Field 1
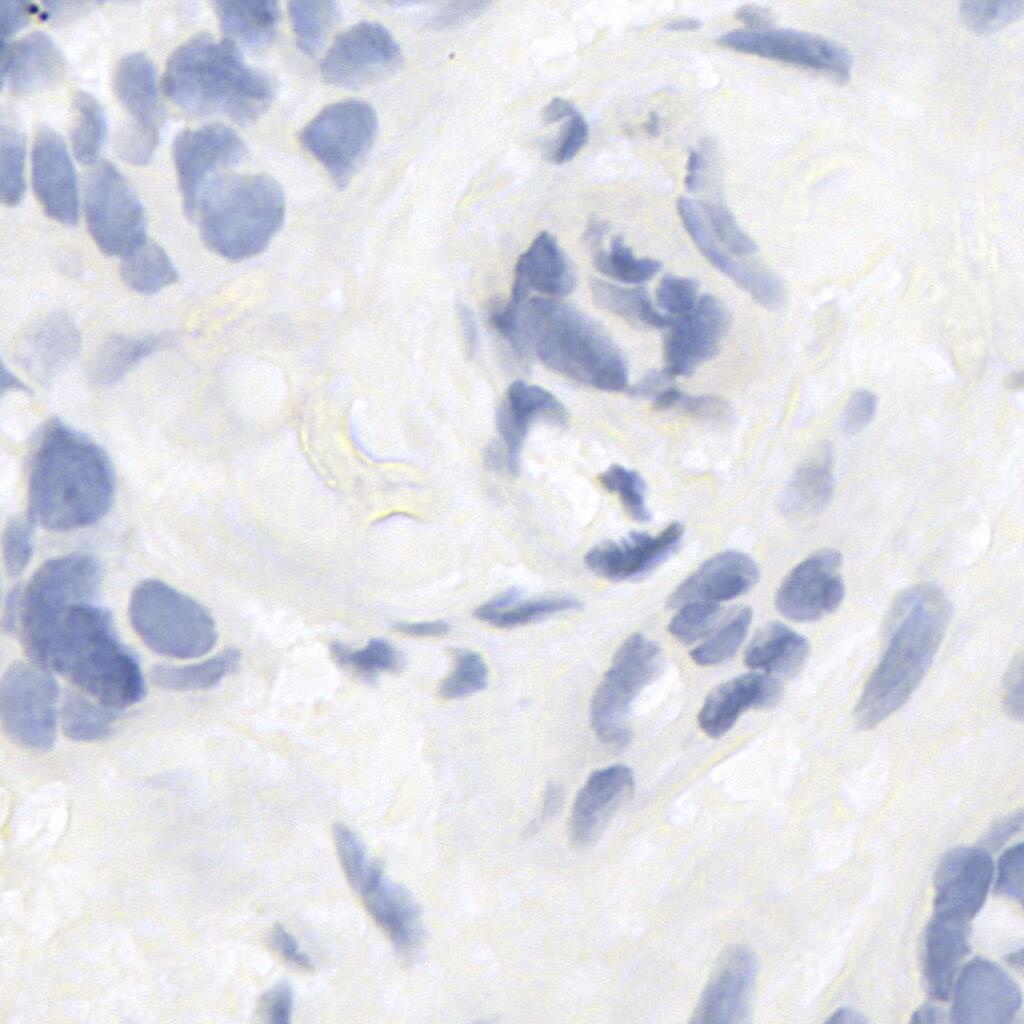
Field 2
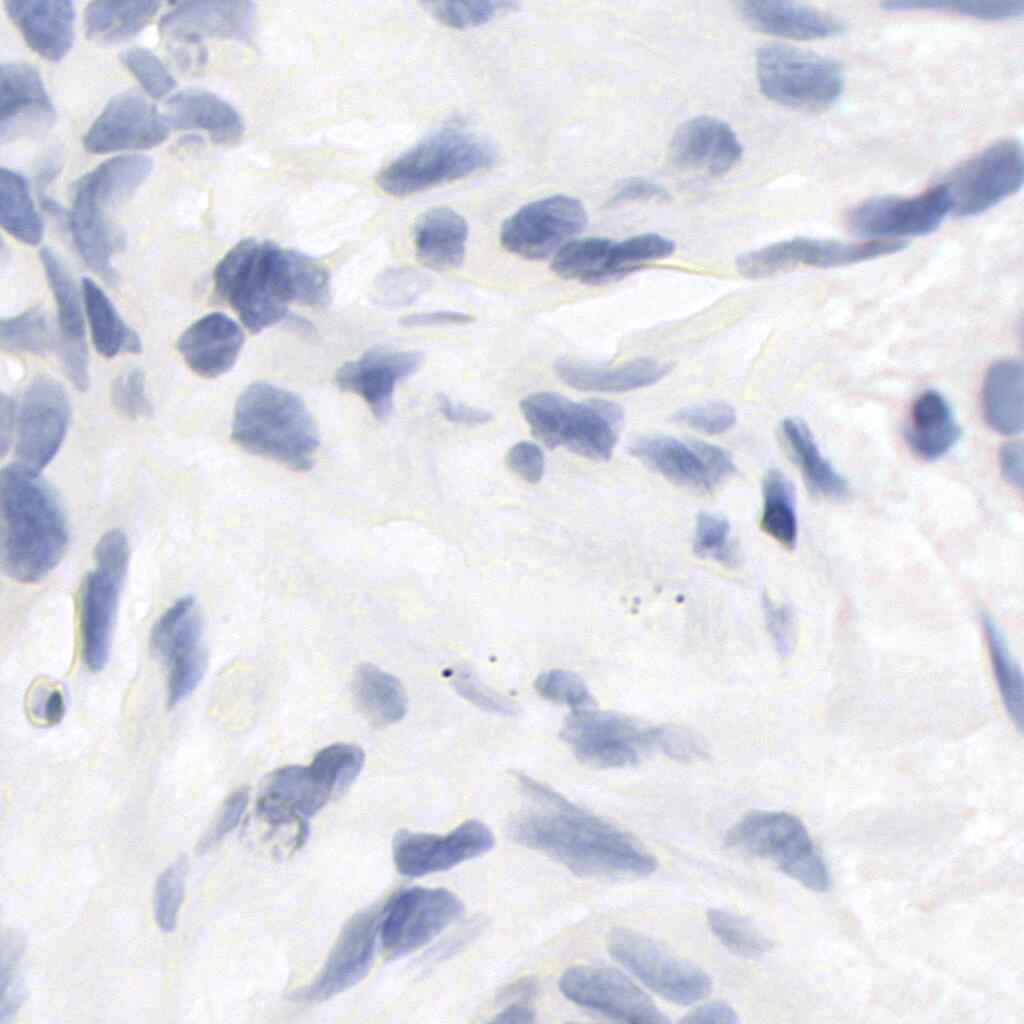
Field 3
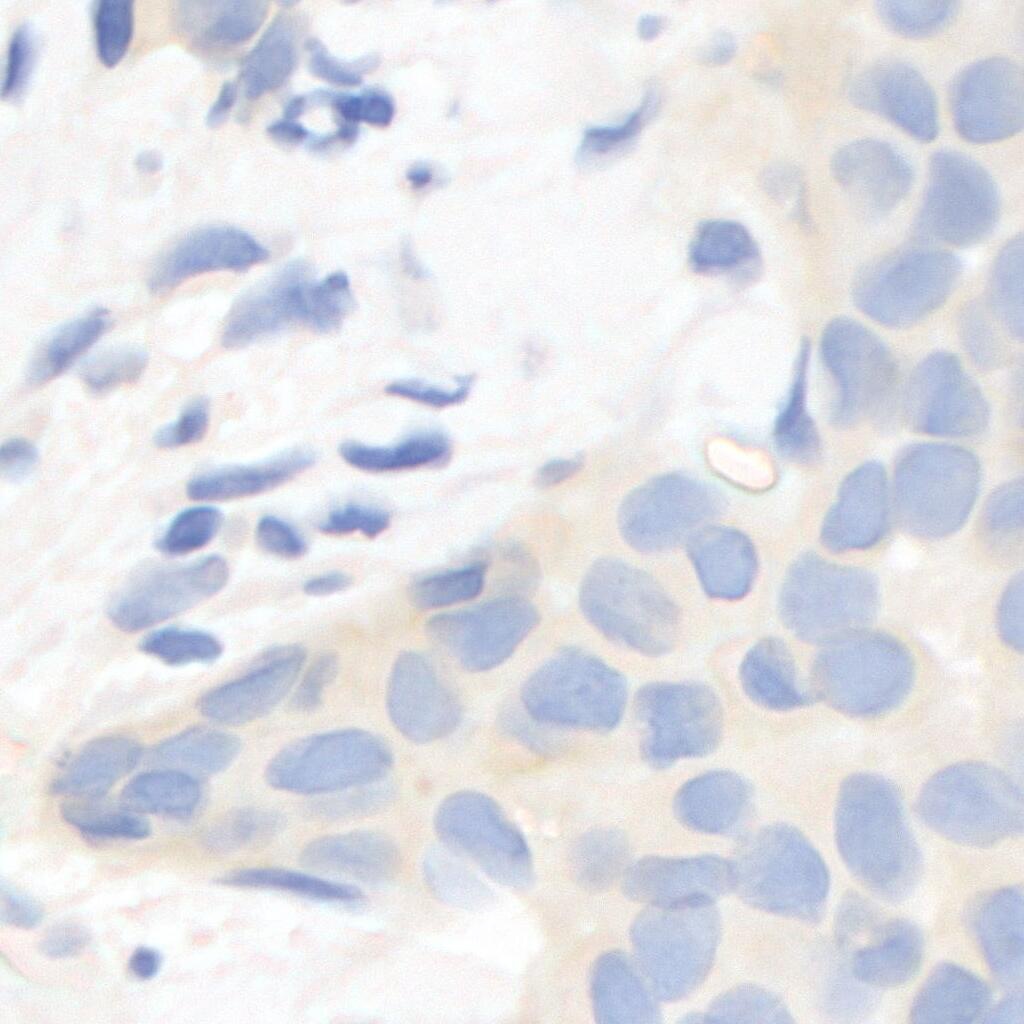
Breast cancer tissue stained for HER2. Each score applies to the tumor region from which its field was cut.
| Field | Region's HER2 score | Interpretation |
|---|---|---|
| 1 | 0 | negative |
| 2 | 0 | negative |
| 3 | 0 | negative |